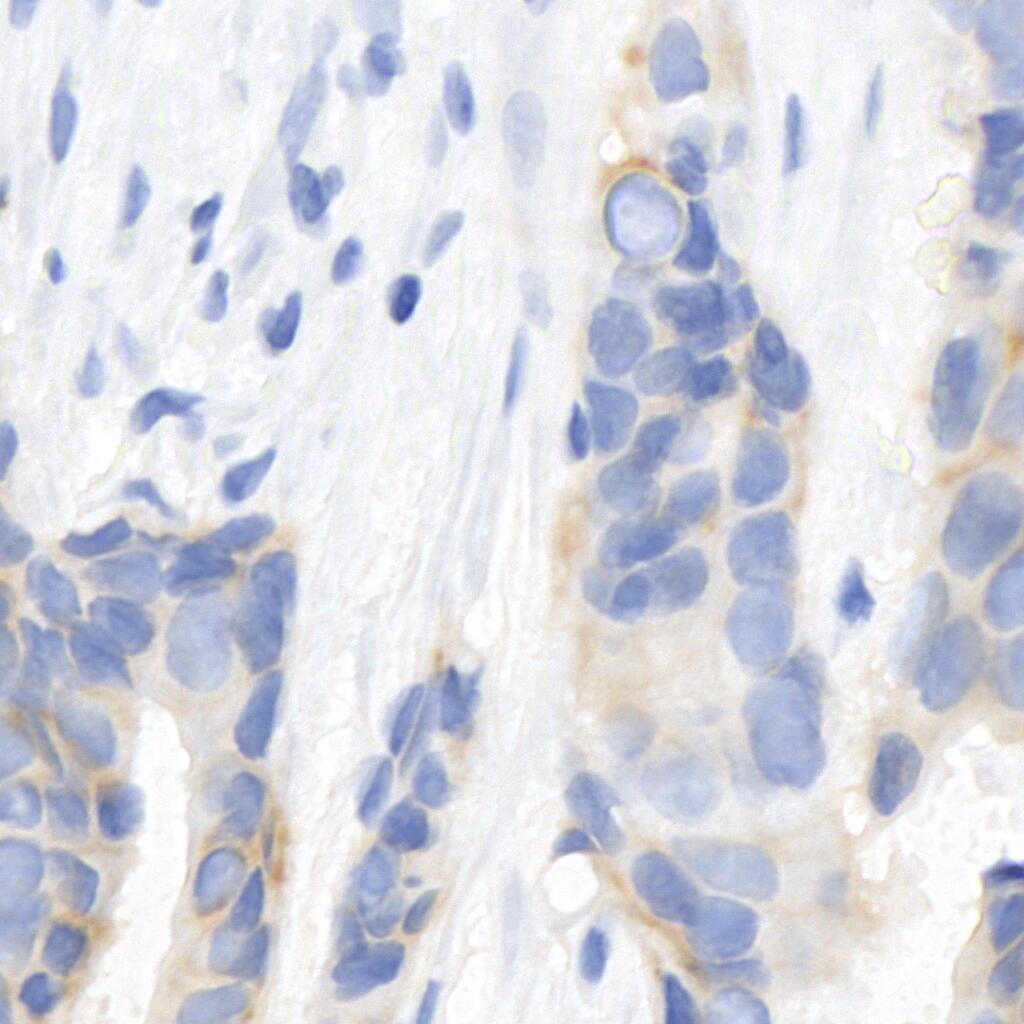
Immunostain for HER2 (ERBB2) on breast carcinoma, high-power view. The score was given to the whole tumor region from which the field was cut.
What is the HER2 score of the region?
IHC score of the tumor region: 1+, negative. This score means faint or weak, incomplete membrane staining.